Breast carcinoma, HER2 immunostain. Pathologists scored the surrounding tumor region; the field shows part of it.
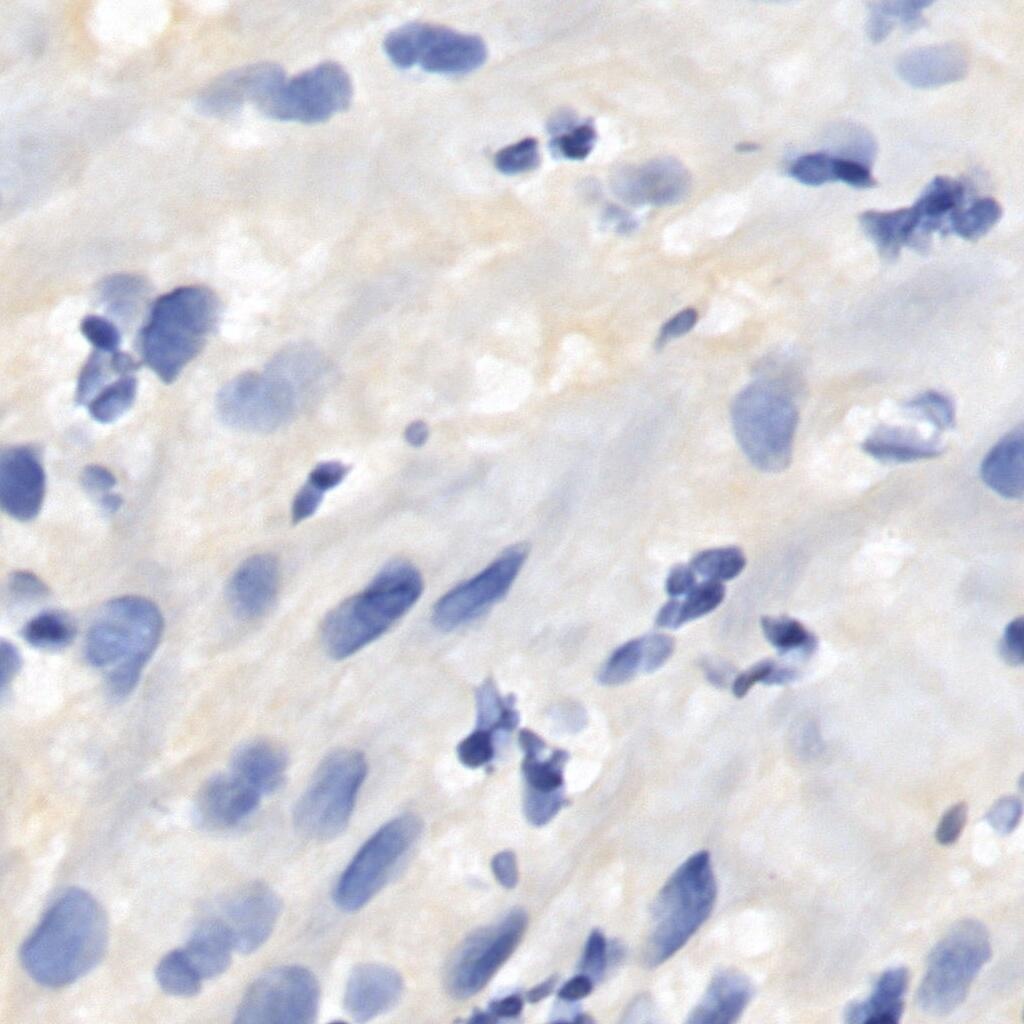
IHC score of the tumor region: 0, negative. A patient's HER2 score is read over the whole tumor, not one field.